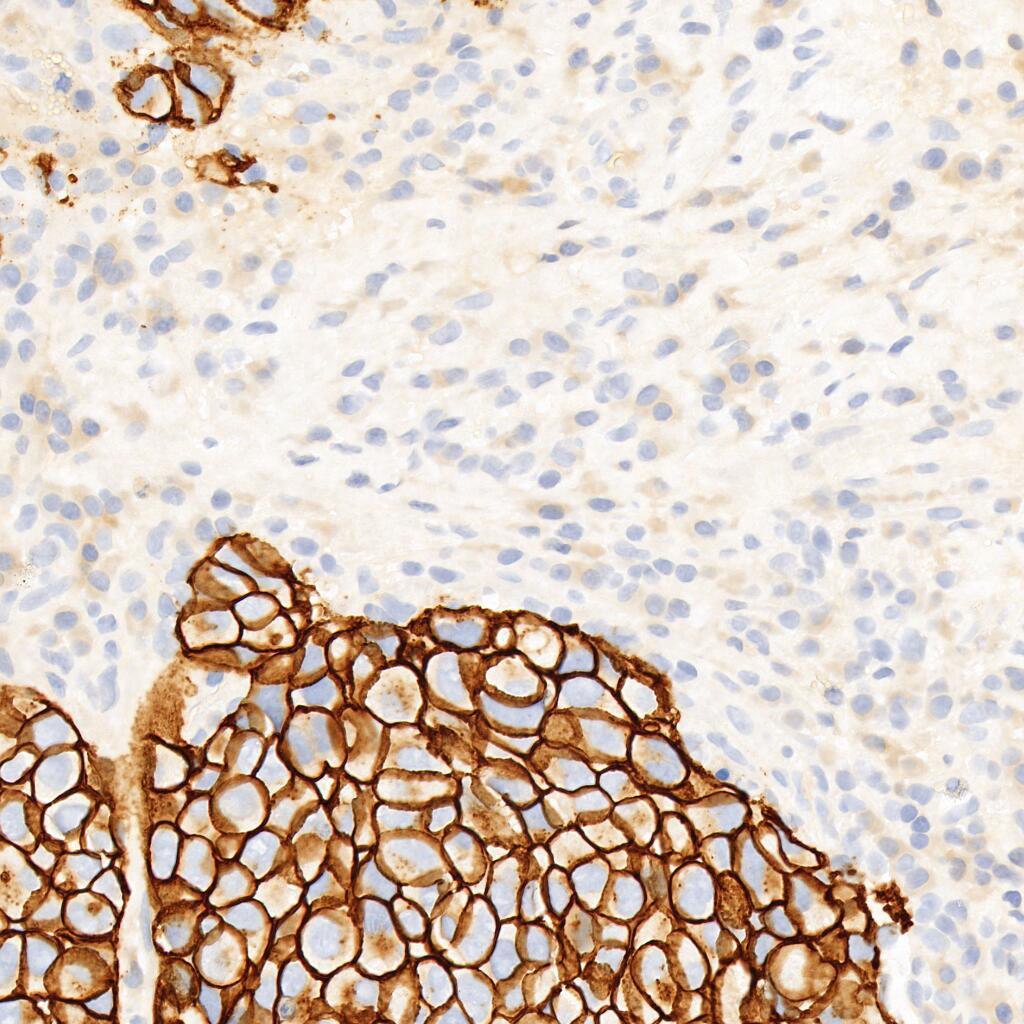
HER2 immunohistochemistry of breast cancer at high magnification.
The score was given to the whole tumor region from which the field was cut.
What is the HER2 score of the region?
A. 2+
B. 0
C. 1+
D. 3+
D. 3+